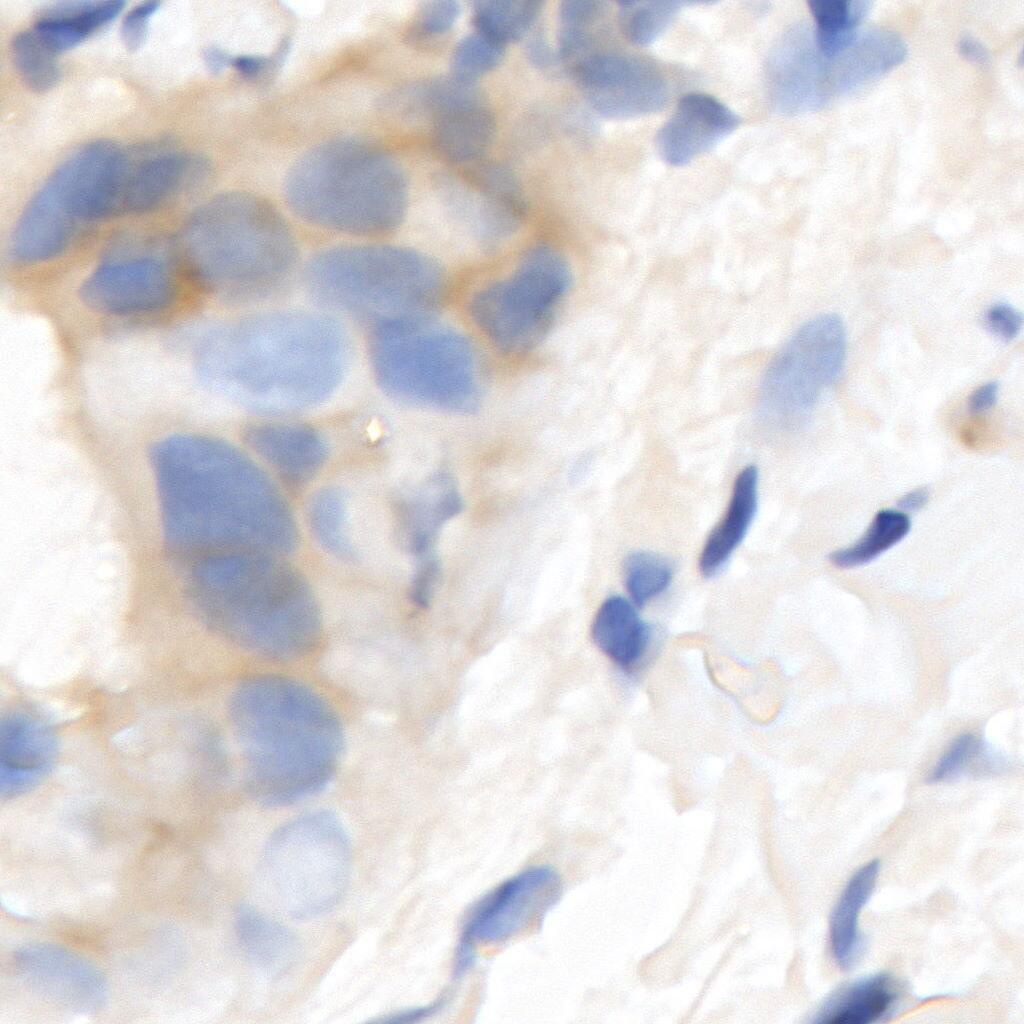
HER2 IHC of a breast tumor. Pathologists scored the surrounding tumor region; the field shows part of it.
Region's HER2 IHC score: 1+
Interpretation: negative